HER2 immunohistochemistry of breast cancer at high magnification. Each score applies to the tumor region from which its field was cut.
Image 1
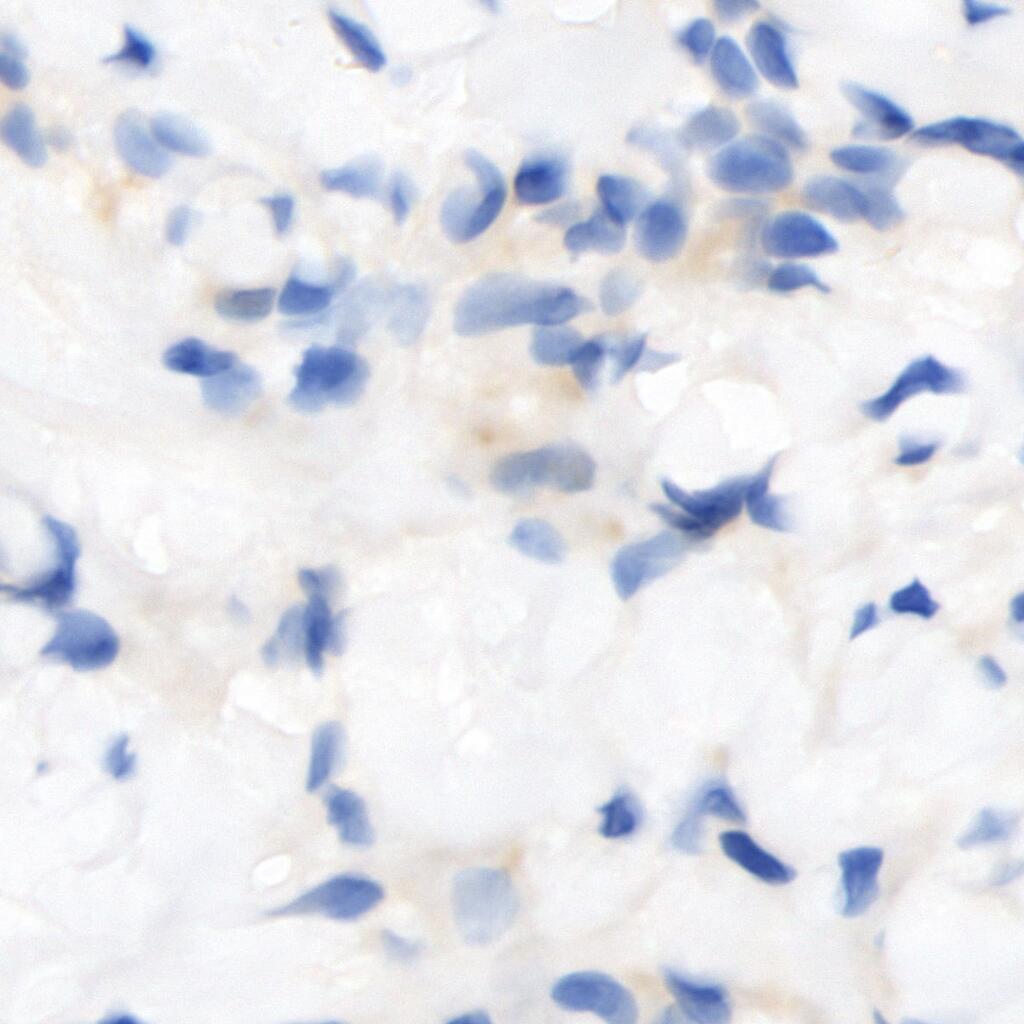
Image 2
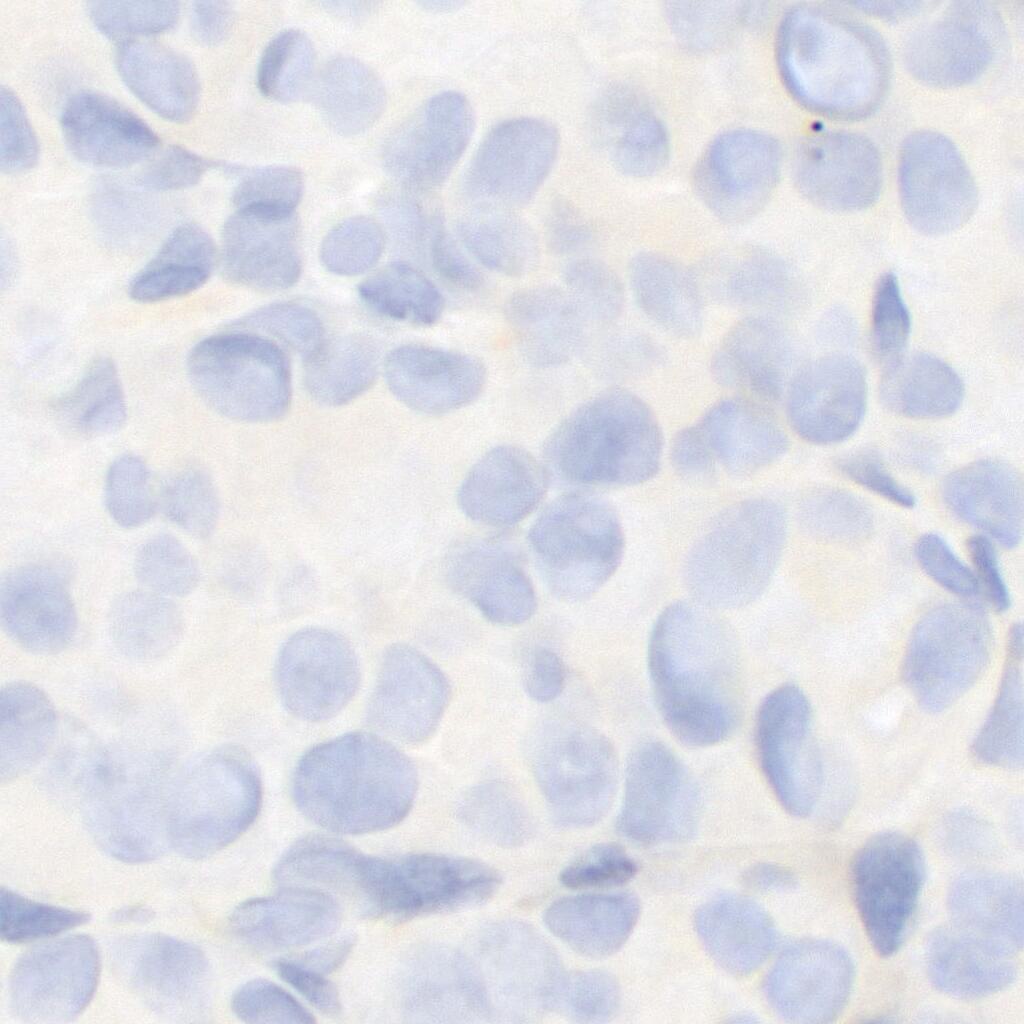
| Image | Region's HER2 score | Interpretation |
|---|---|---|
| 1 | 0 | negative |
| 2 | 0 | negative |